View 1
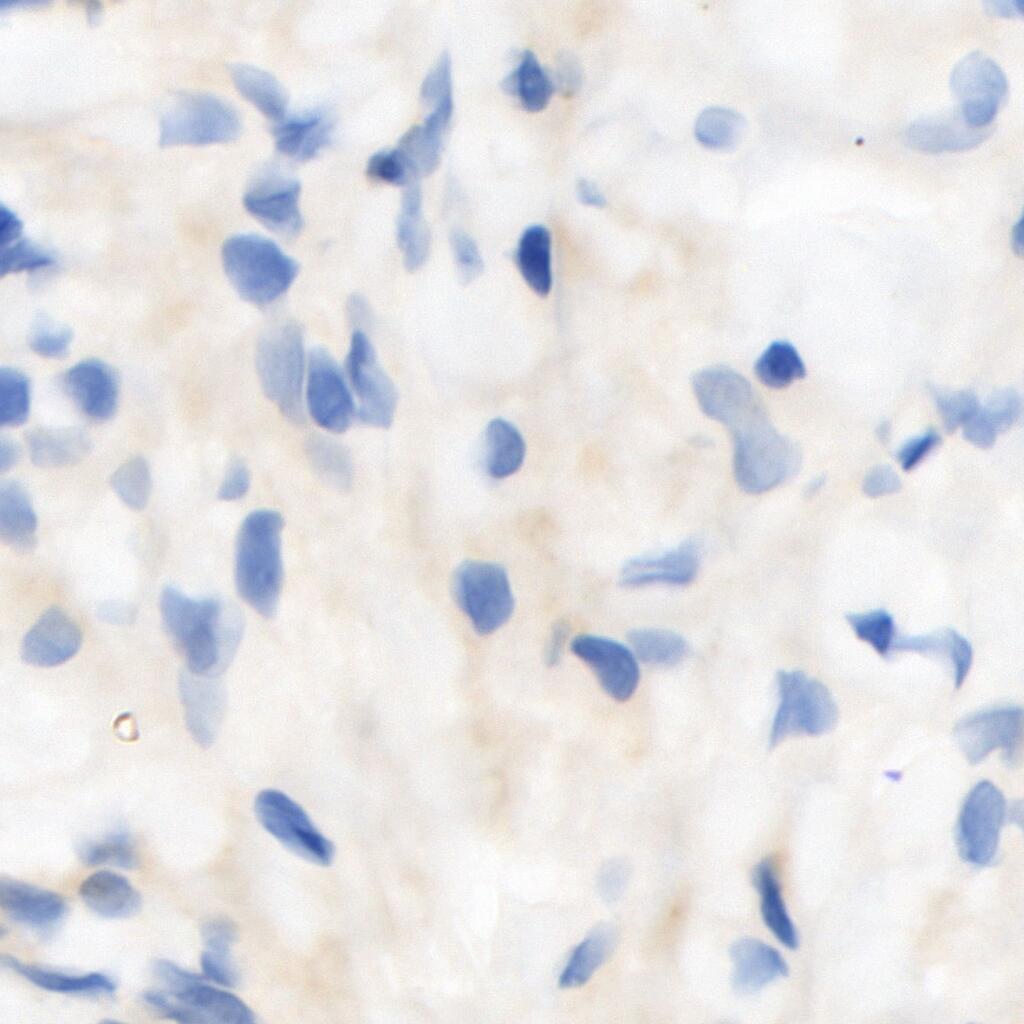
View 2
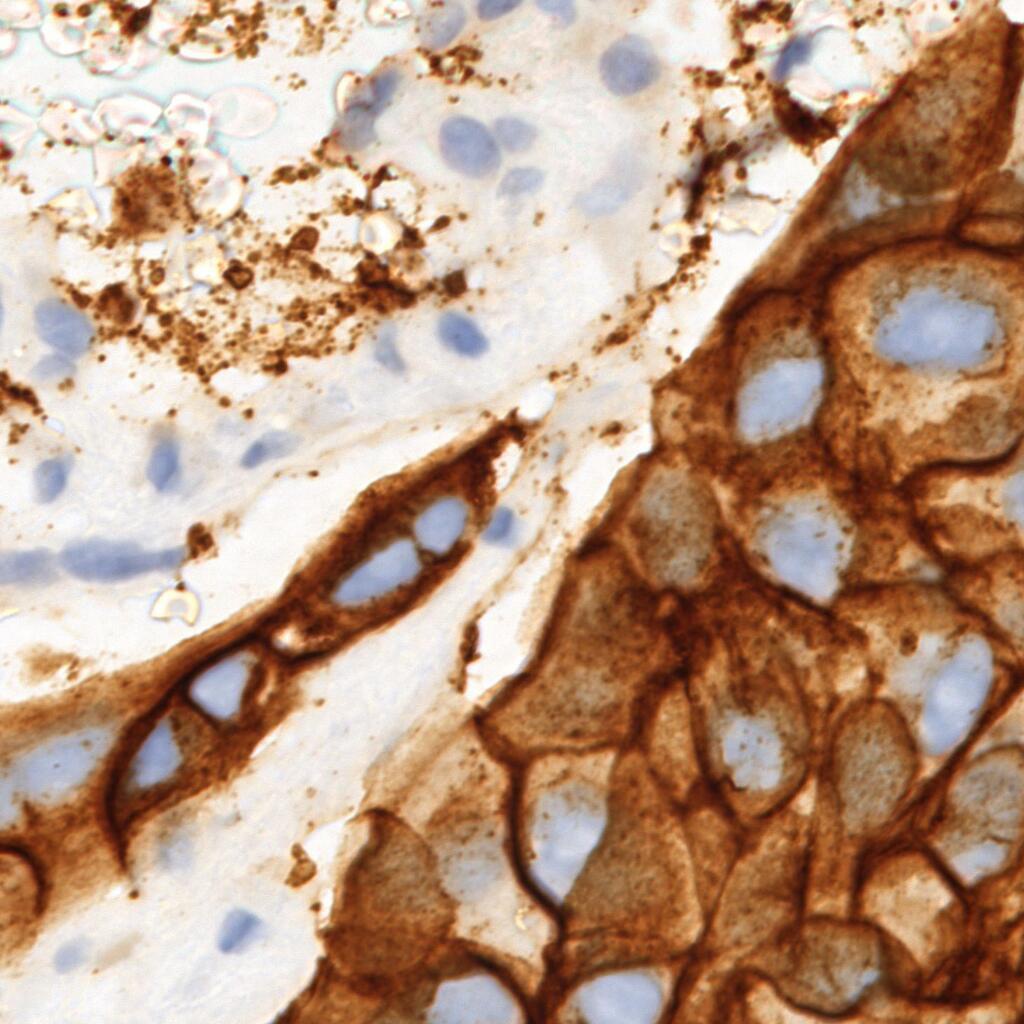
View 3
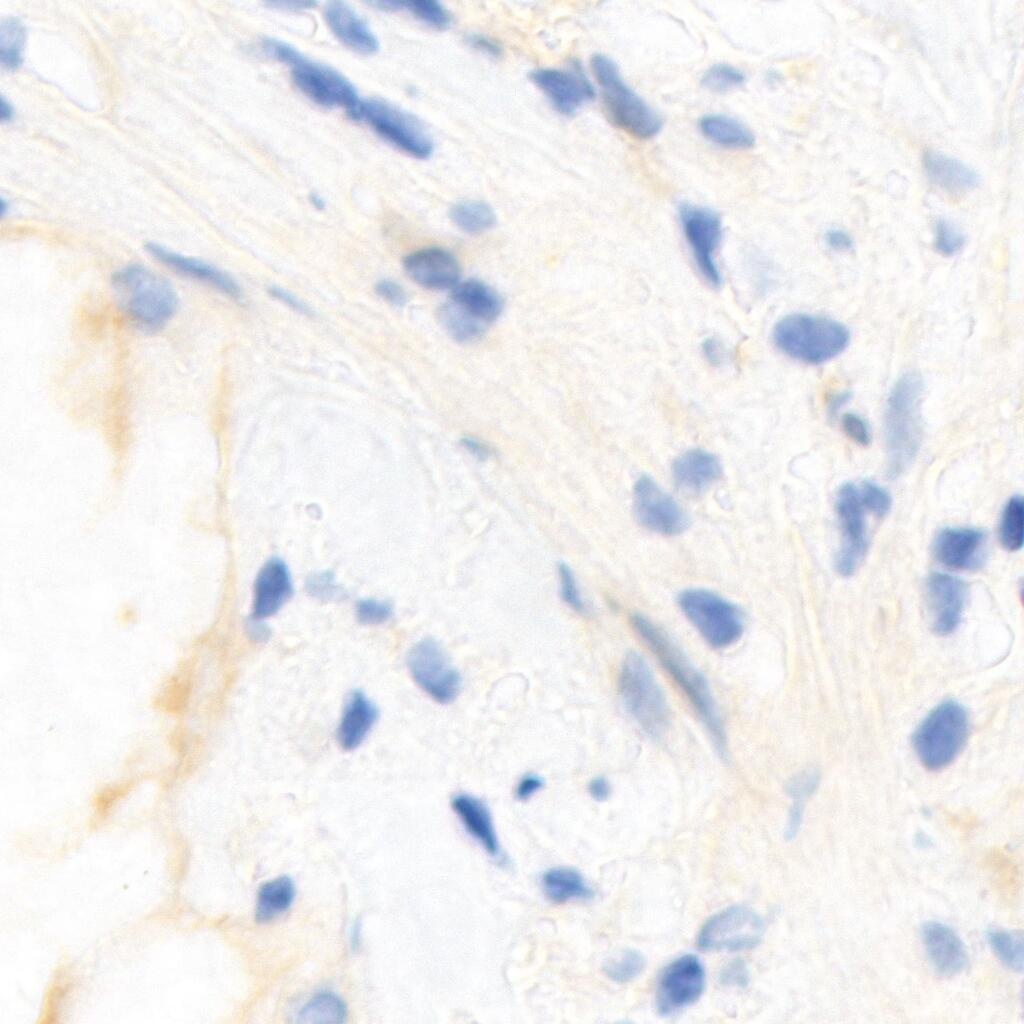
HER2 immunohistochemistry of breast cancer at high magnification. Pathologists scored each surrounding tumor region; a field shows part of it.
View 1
HER2 score of the region: 0, negative.
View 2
The region is positive for HER2 by immunohistochemistry (score 3+).
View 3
Region's HER2 IHC score: 0 (negative).